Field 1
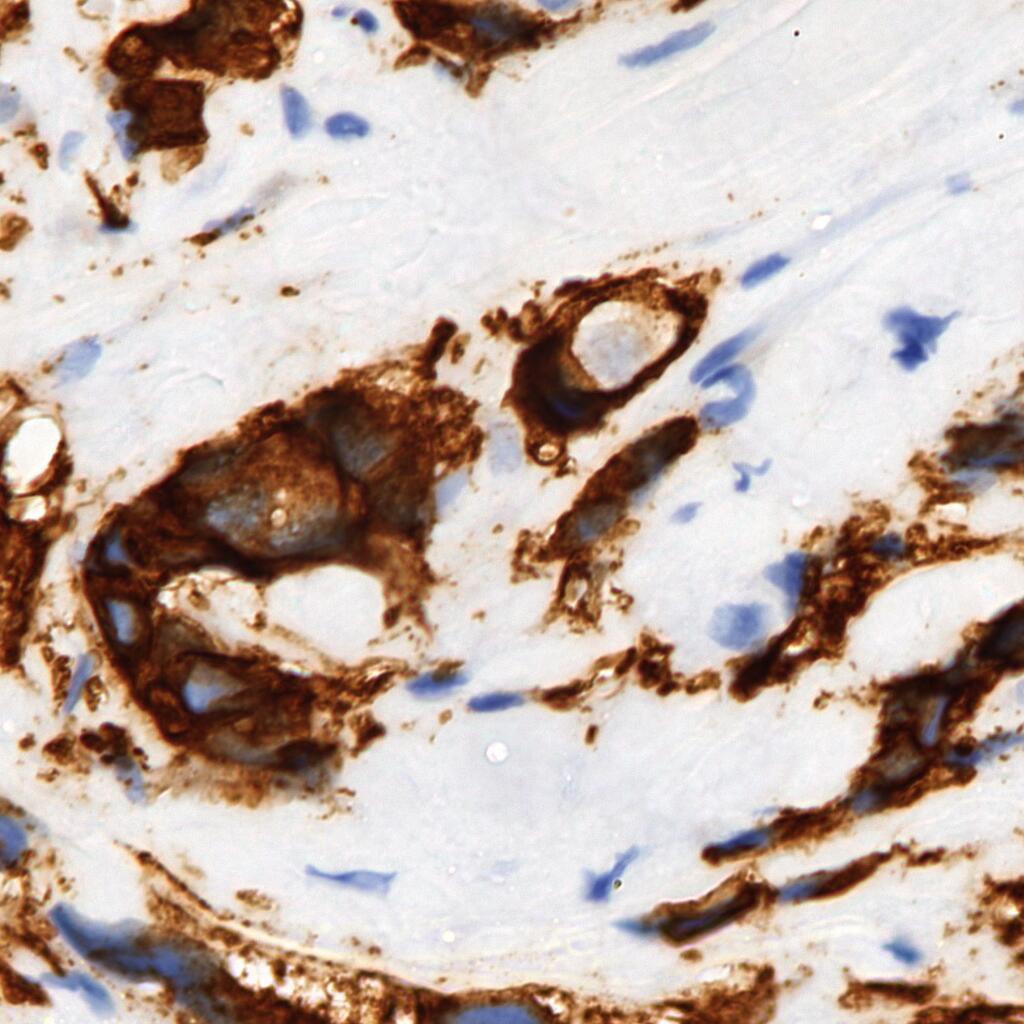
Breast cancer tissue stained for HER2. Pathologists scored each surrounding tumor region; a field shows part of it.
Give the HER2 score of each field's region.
HER2 score of the region: 3+ (positive).
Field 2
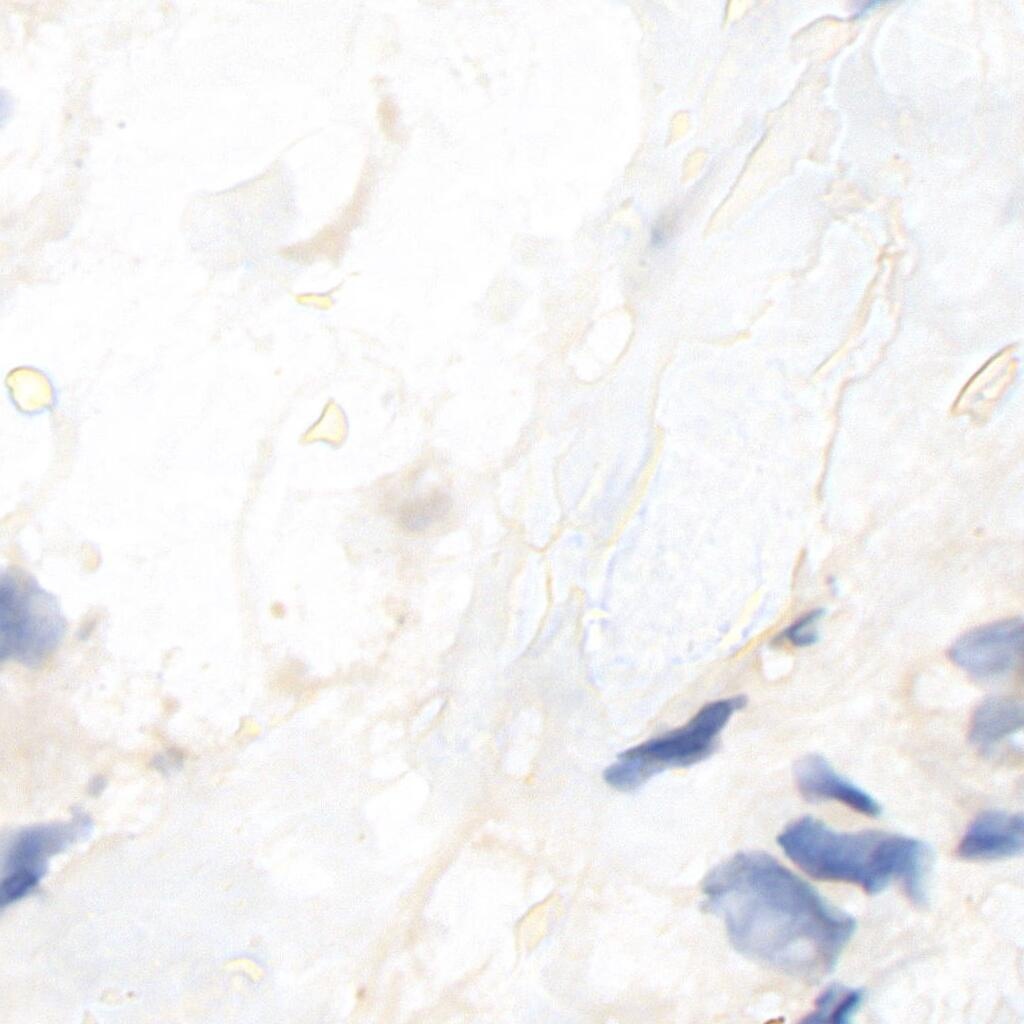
IHC score of the tumor region: 0 (negative).